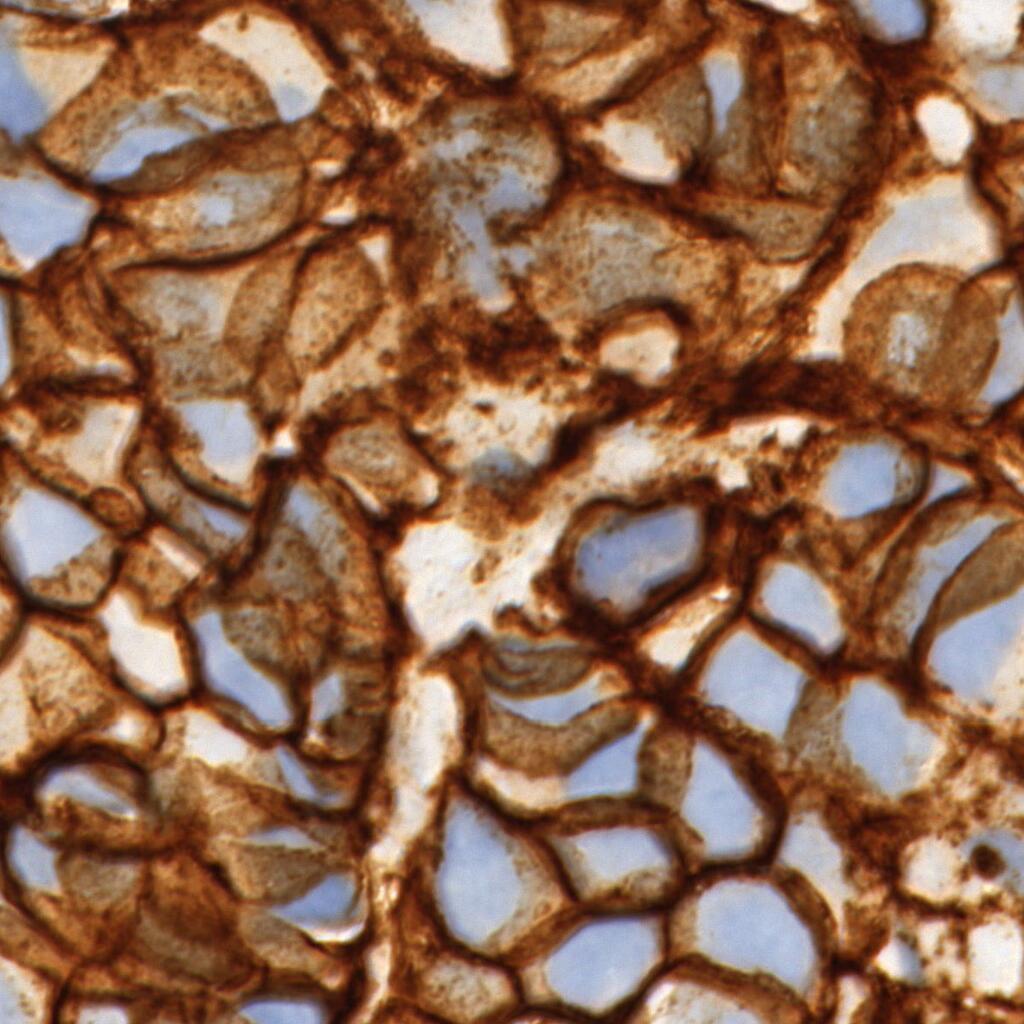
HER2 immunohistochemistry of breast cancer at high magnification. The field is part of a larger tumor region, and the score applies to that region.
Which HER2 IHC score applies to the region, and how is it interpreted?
The region scores 3+, which is positive.